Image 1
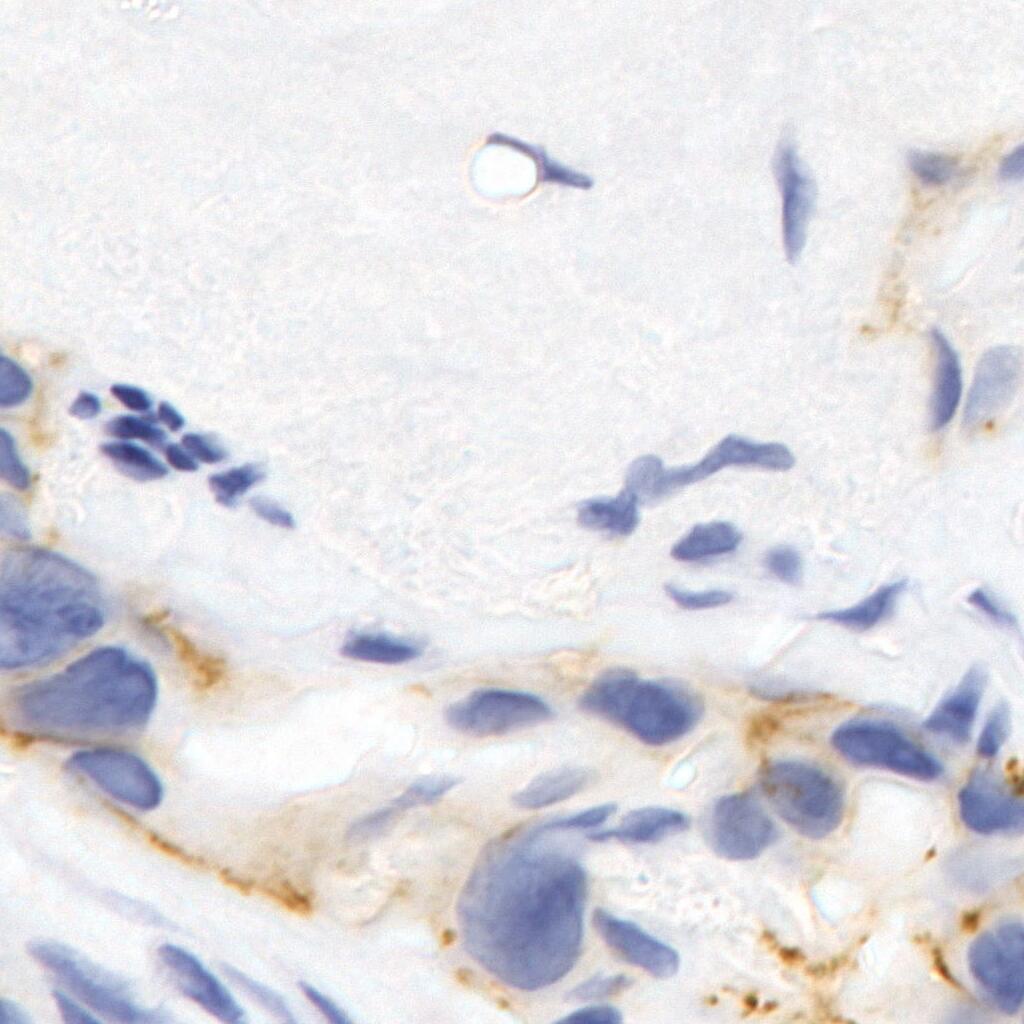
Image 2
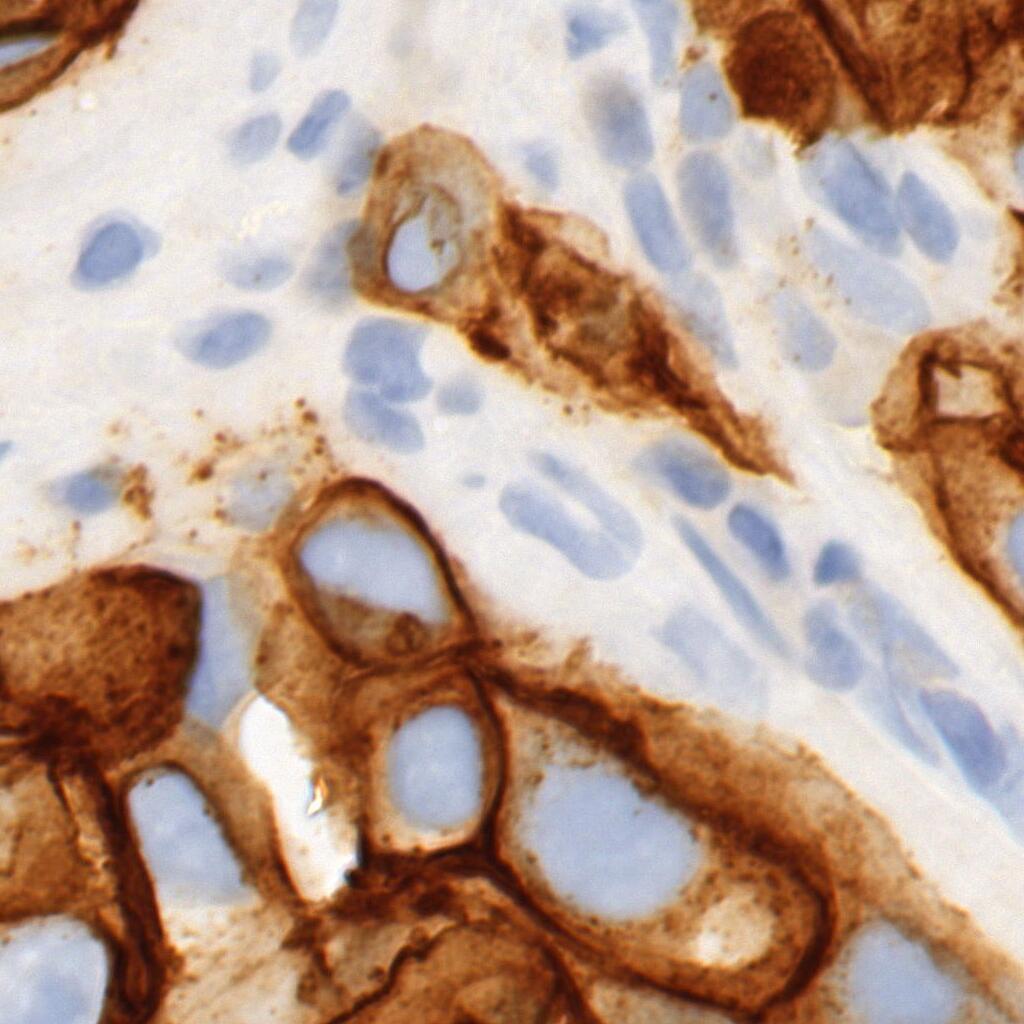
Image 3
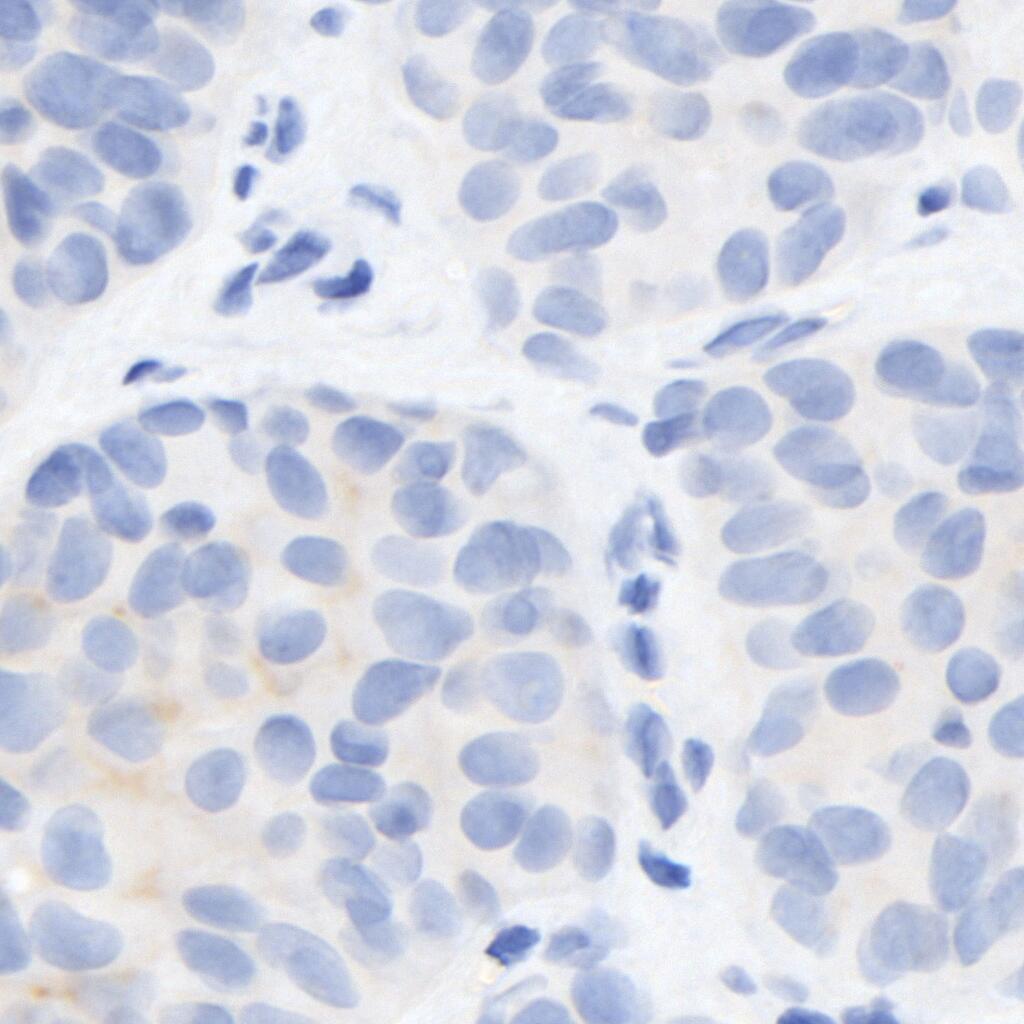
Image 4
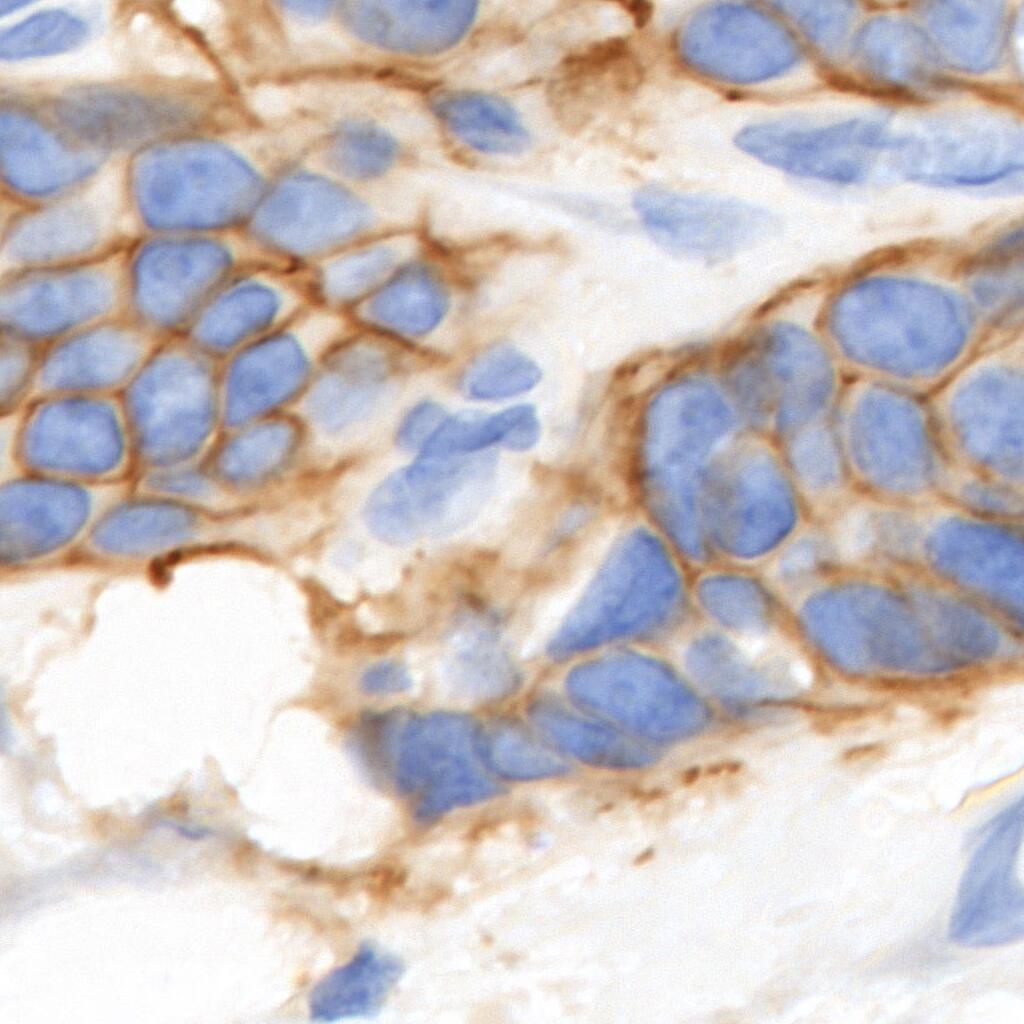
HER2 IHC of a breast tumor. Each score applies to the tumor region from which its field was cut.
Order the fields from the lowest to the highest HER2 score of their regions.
Image 3 (0), Image 1 (1+), Image 4 (2+), Image 2 (3+).
Image 1: negative.
Image 2: positive.
Image 3: negative.
Image 4: equivocal.